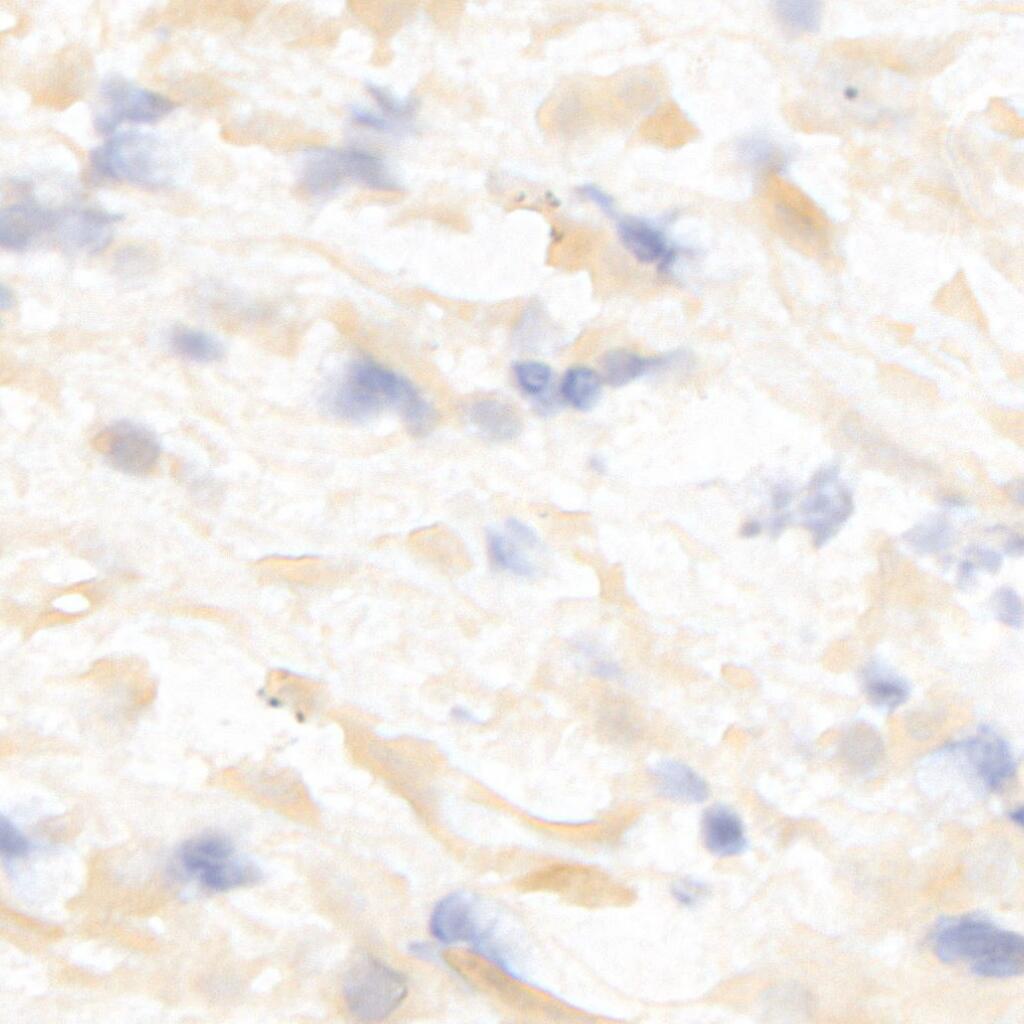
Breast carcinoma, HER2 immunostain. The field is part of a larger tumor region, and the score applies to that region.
{"region_her2_score": "0", "interpretation": "negative"}